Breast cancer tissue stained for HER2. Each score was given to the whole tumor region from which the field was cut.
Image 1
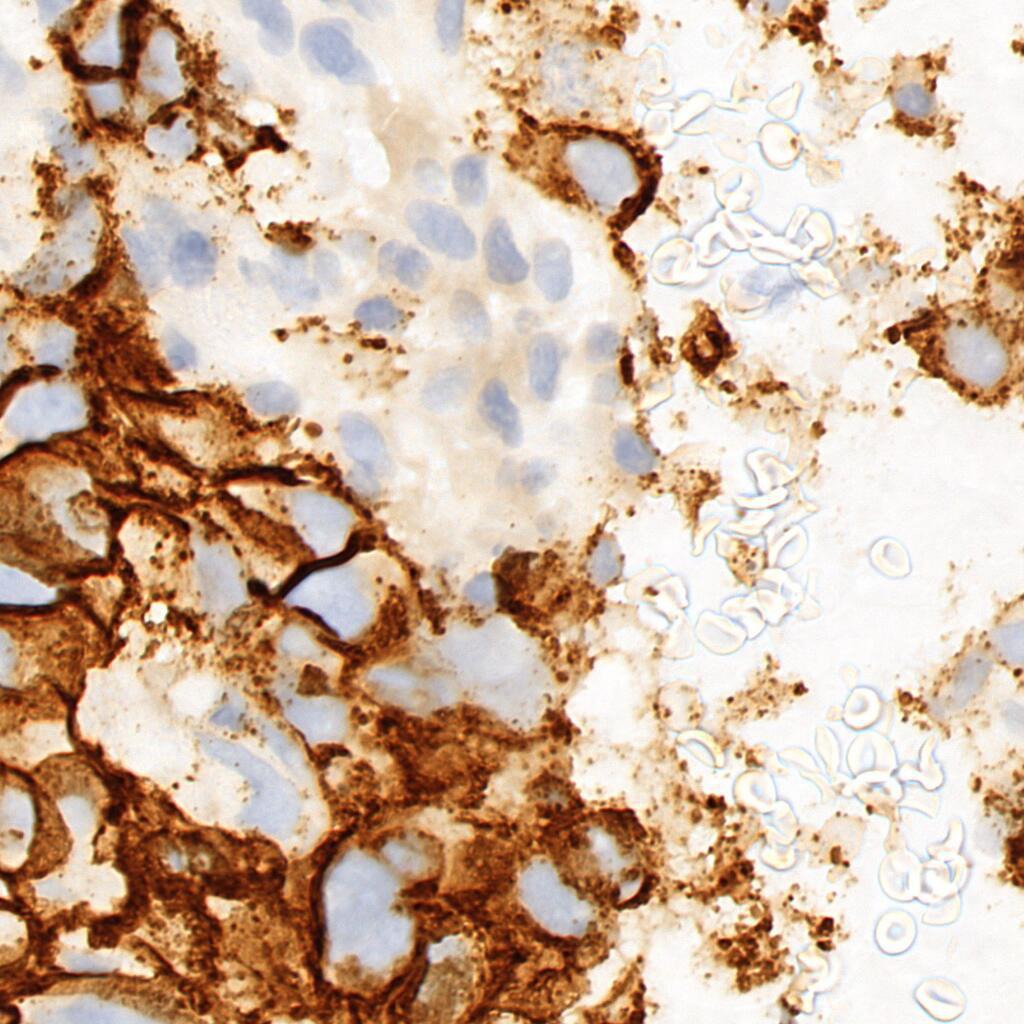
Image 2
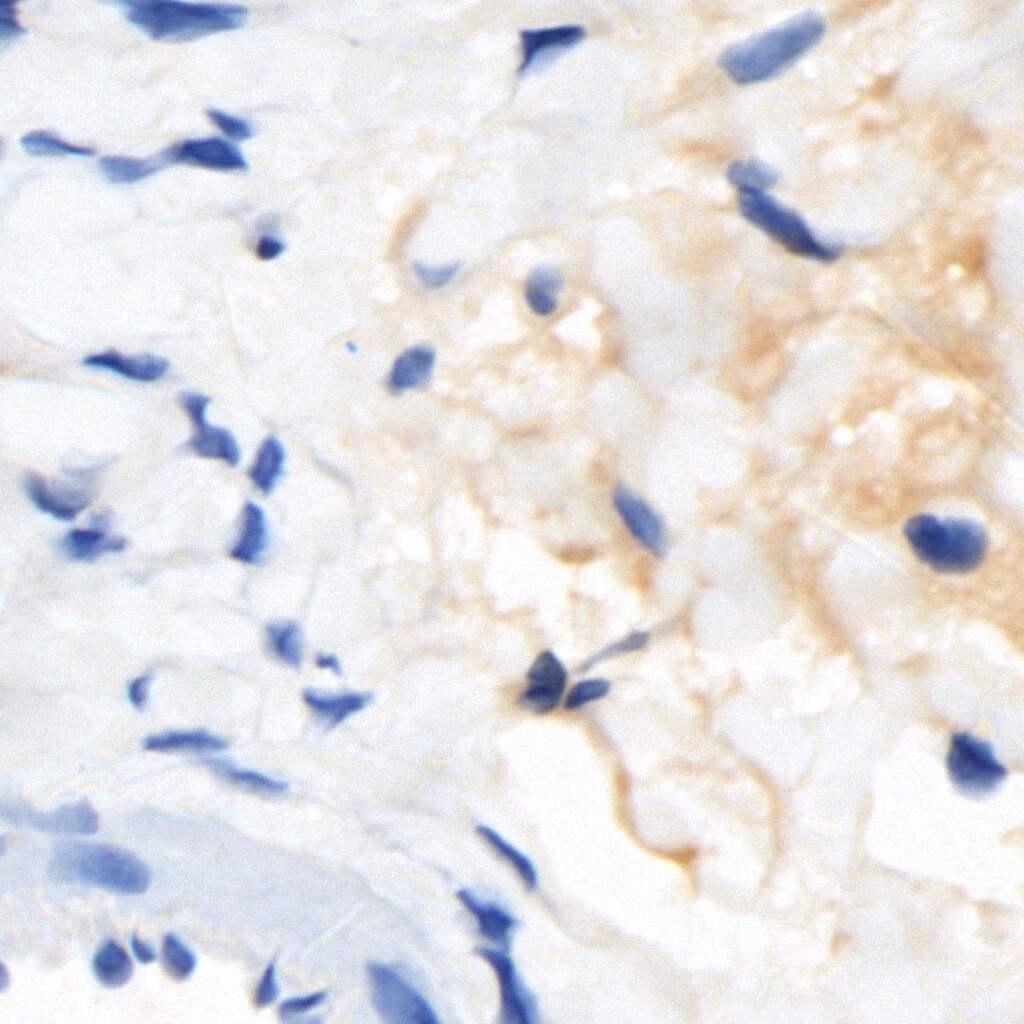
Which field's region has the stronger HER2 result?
The region of Image 1 (3+) scores higher than the region of Image 2 (0).
Image 1: positive.
Image 2: negative.